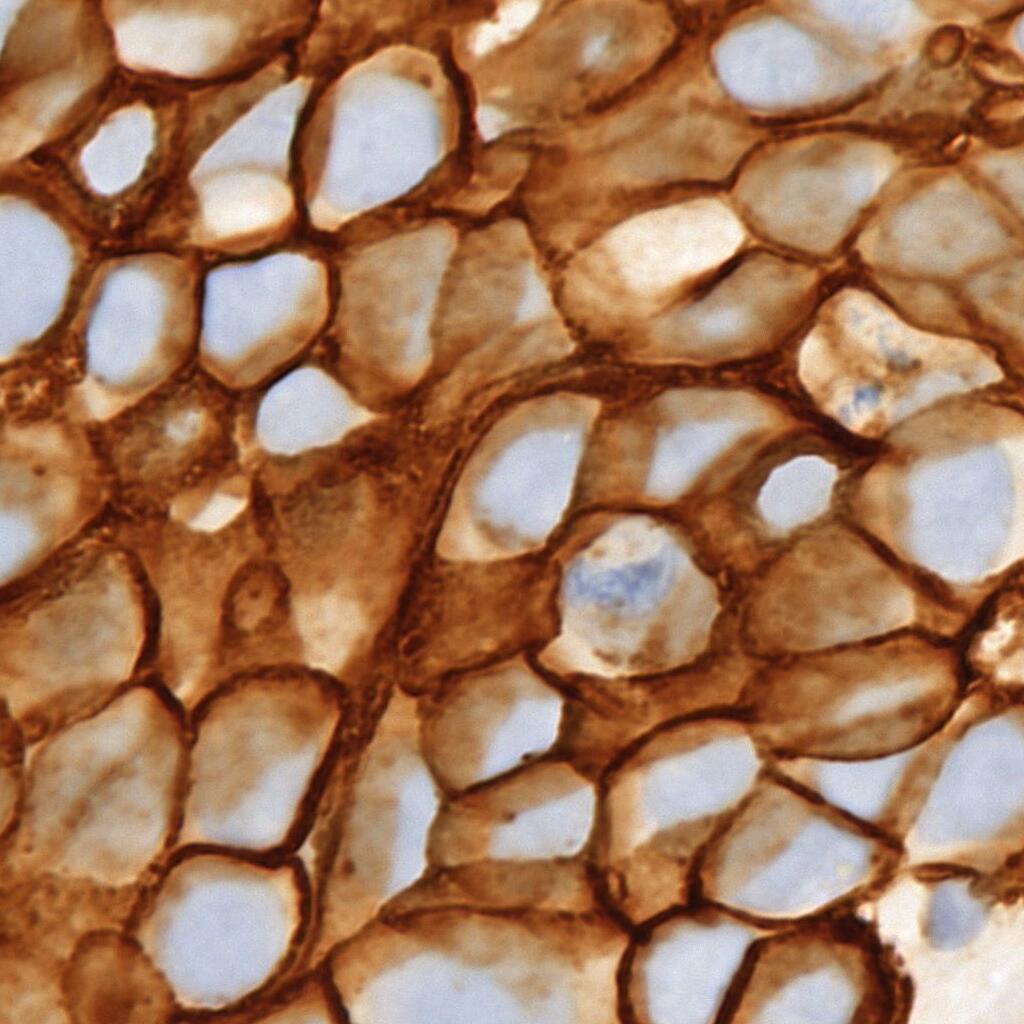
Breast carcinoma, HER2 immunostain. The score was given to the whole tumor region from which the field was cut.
{"region_her2_score": "3+", "interpretation": "positive"}